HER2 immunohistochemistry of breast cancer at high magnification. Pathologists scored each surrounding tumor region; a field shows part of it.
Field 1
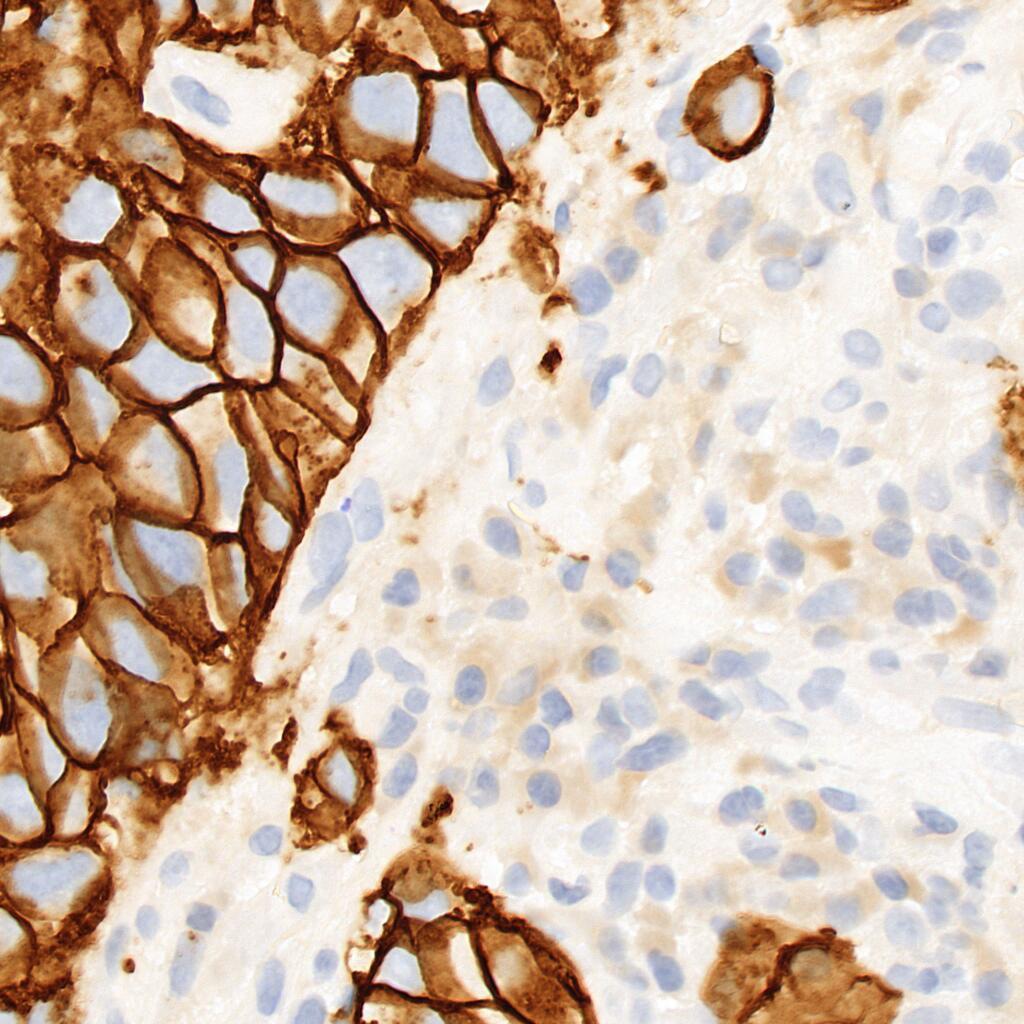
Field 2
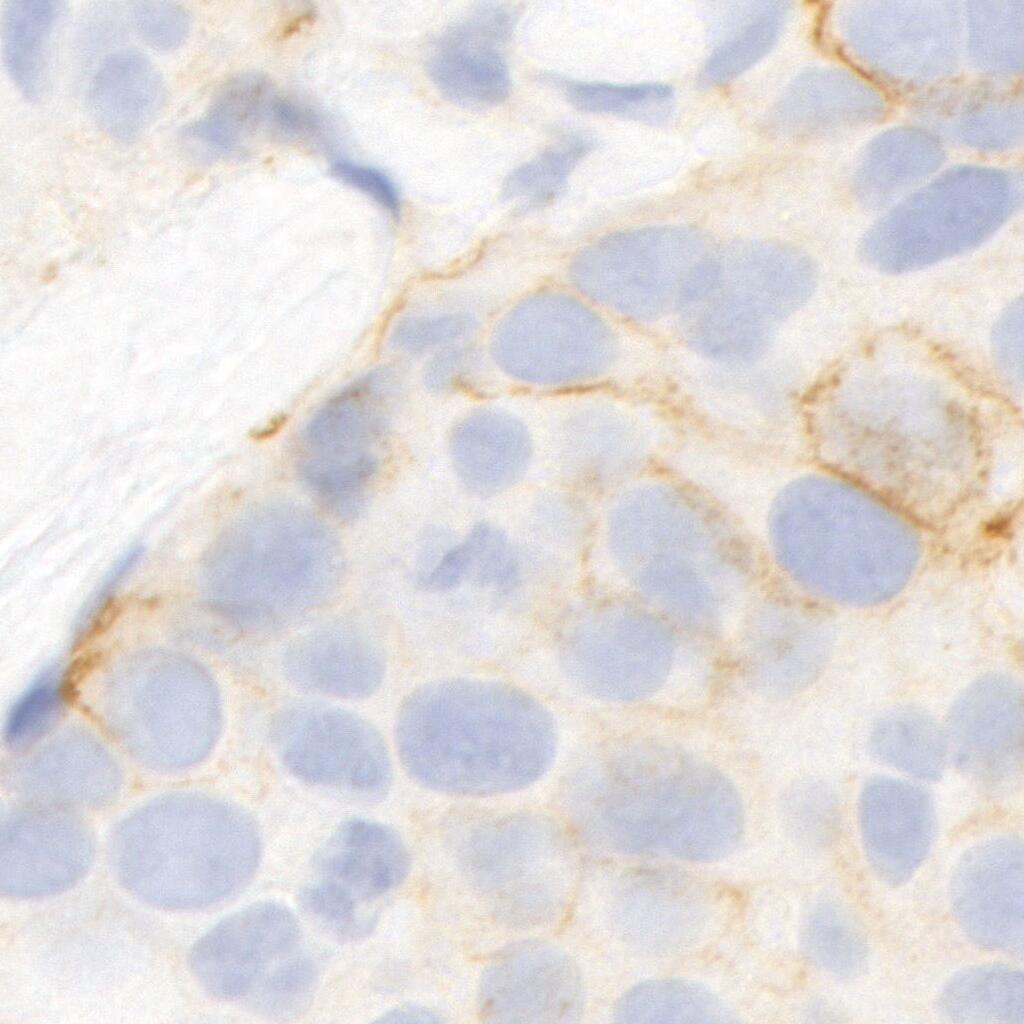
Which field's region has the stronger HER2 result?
The region of Field 1 (3+) scores higher than the region of Field 2 (1+).
Field 1: positive.
Field 2: negative.